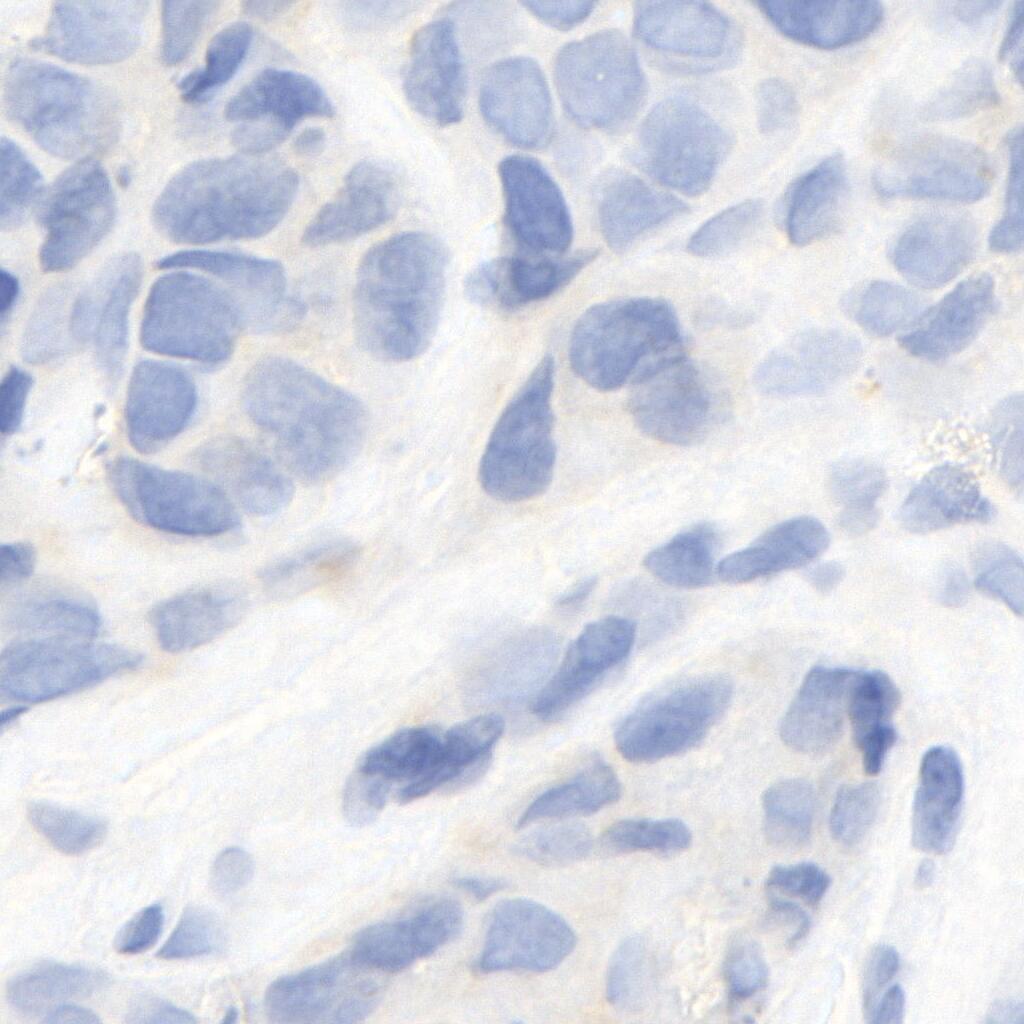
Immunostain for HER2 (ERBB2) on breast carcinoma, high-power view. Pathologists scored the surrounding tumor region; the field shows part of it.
The region scores 0, which is negative. A patient's HER2 score is read over the whole tumor, not one field.